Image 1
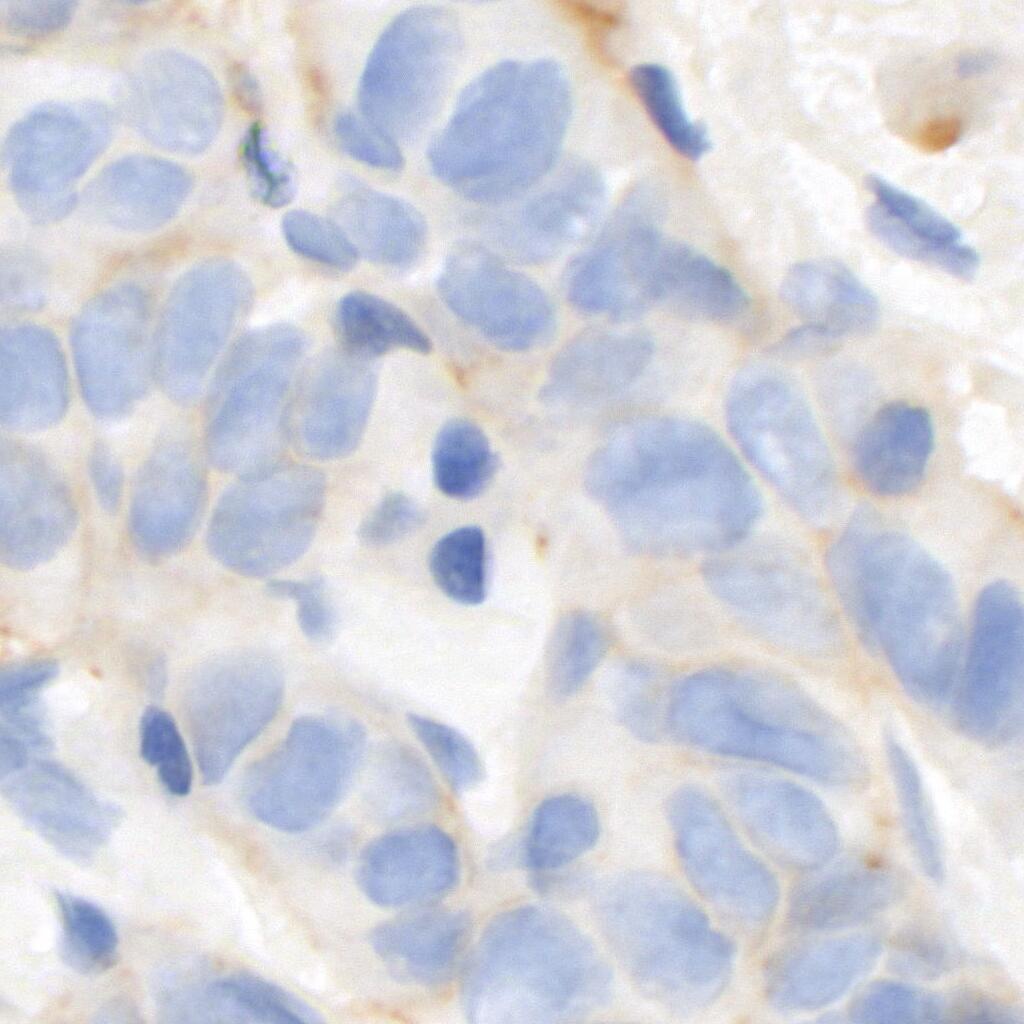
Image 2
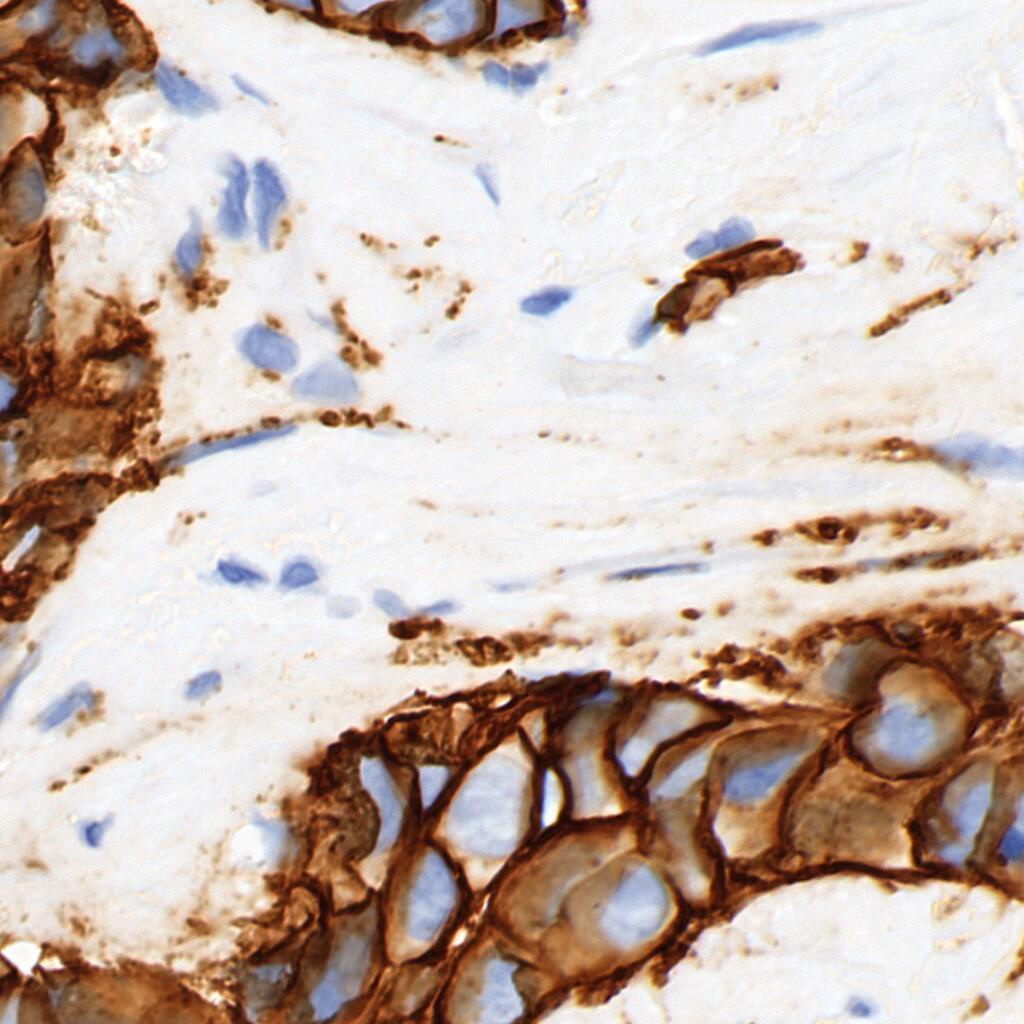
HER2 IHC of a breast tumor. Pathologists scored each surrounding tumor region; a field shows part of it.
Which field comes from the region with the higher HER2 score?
The region of Image 2 (3+) scores higher than the region of Image 1 (1+).
Image 1: negative.
Image 2: positive.